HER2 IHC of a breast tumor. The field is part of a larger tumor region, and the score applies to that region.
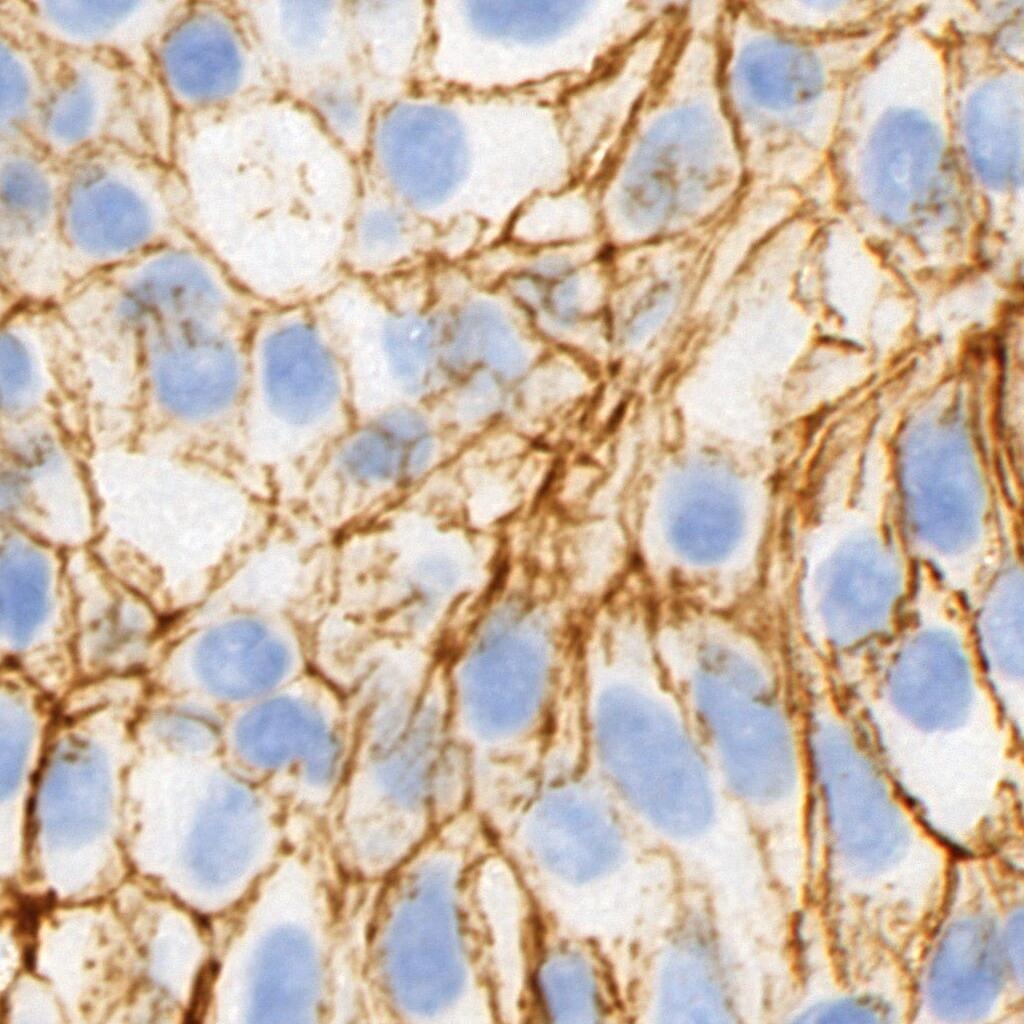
HER2 score of the region: 2+ (equivocal).